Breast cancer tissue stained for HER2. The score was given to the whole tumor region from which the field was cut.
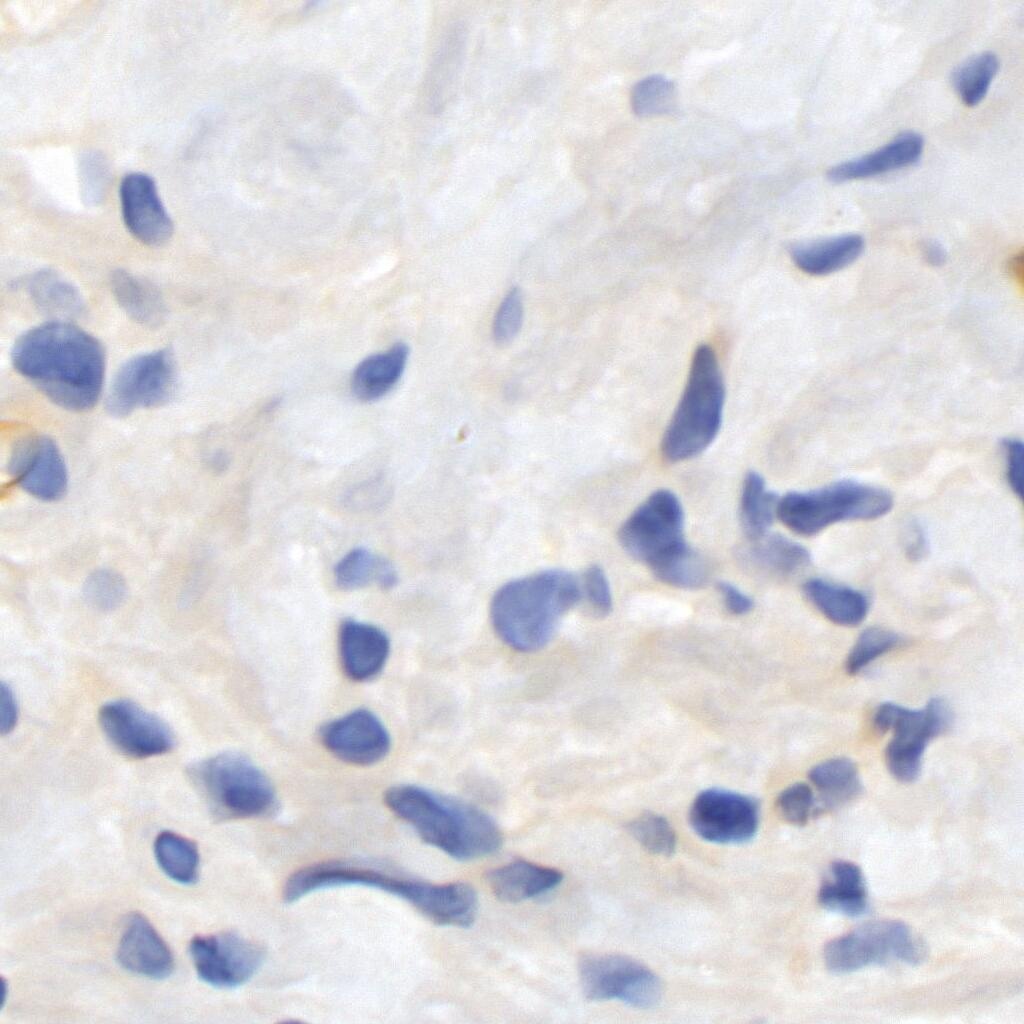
{"region_her2_ihc_score": "0", "interpretation": "negative"}